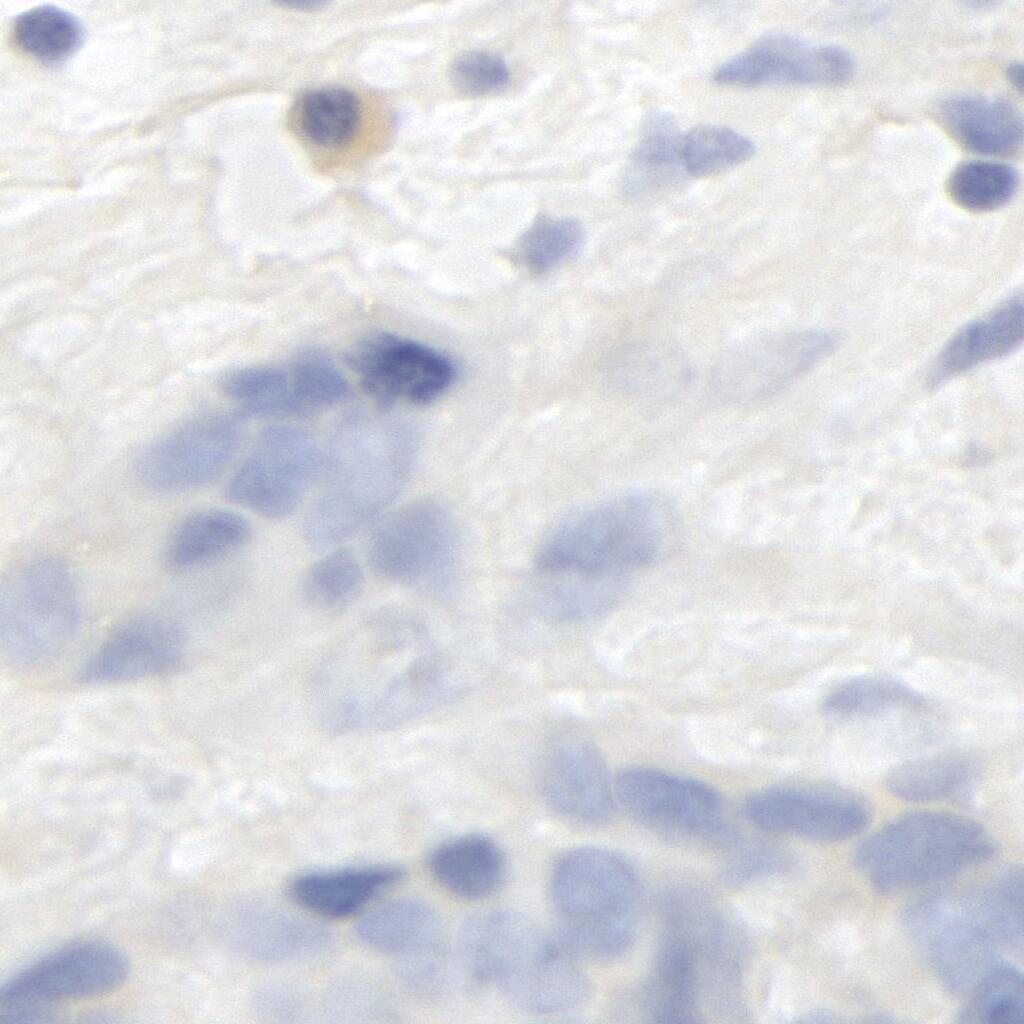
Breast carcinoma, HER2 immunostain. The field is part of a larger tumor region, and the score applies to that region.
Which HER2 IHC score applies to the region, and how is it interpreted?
HER2 score of the region: 1+, negative.